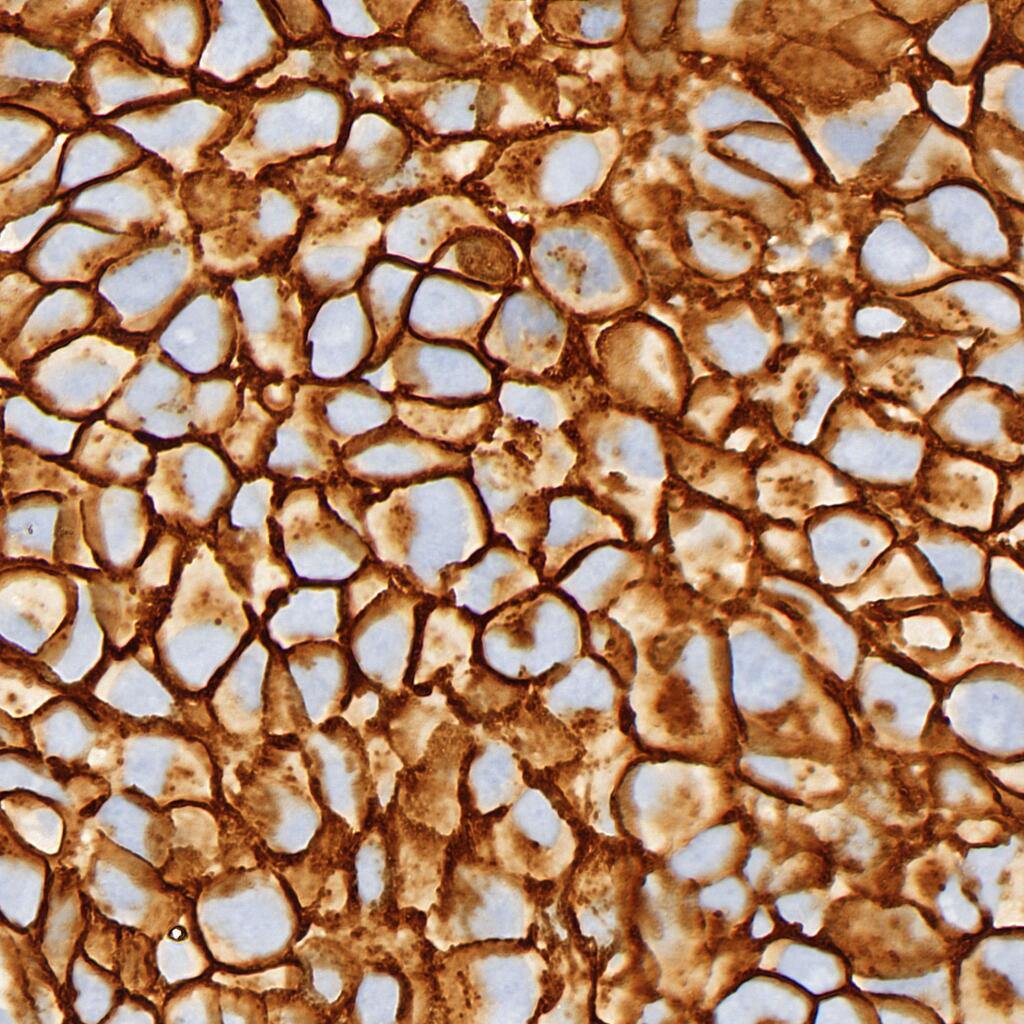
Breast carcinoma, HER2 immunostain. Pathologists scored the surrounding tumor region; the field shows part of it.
The region is positive for HER2 by immunohistochemistry (score 3+). A patient's HER2 score is read over the whole tumor, not one field.